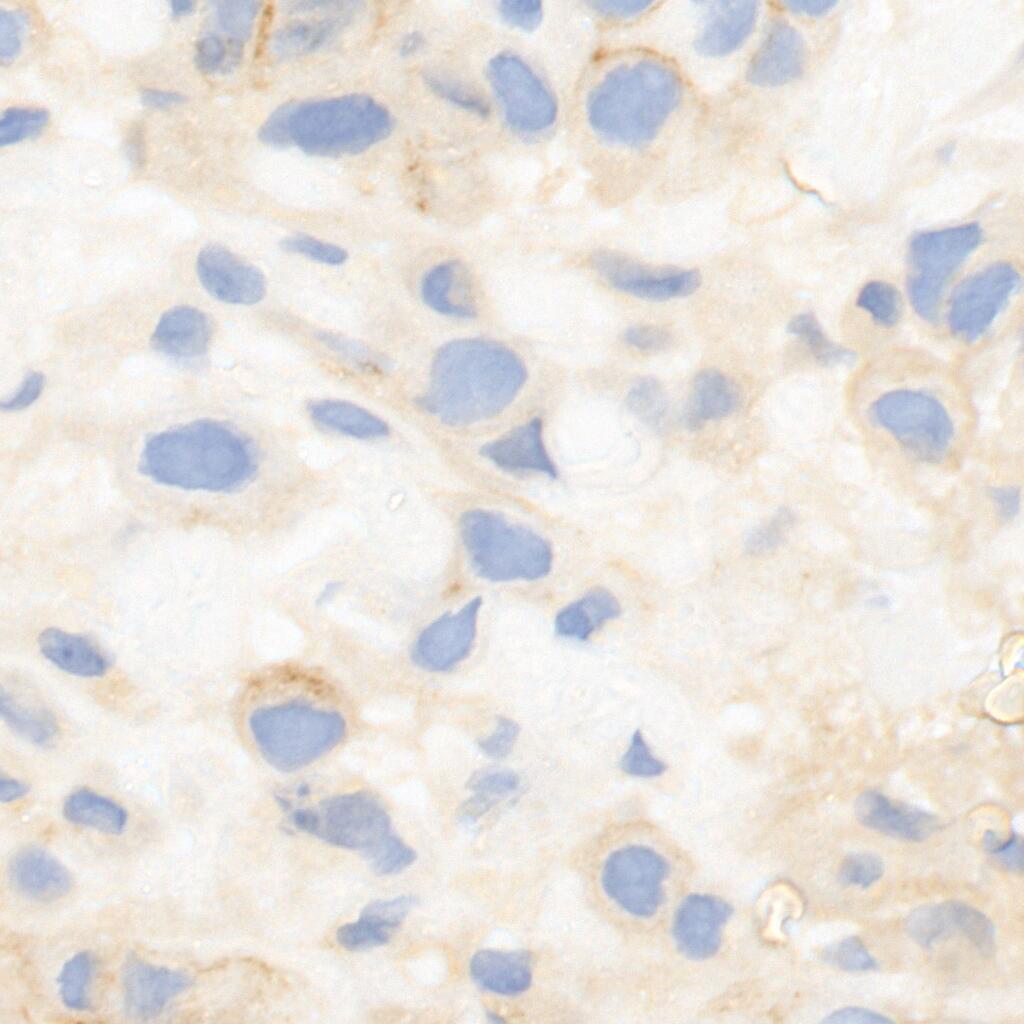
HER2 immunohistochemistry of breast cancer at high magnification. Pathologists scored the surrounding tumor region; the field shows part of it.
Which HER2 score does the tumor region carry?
Region's HER2 IHC score: 1+, negative.